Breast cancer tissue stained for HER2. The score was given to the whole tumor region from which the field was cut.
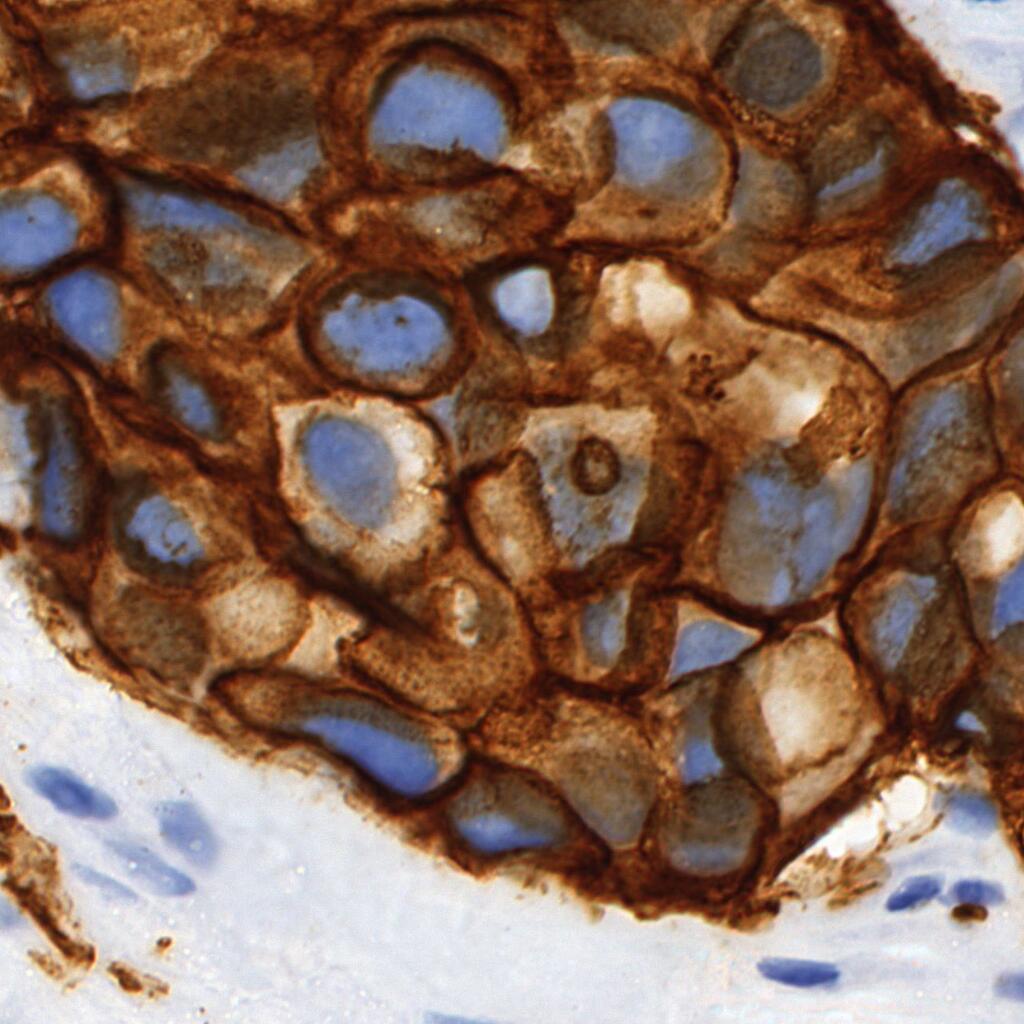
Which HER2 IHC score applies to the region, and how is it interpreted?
The region is positive for HER2 by immunohistochemistry (score 3+).